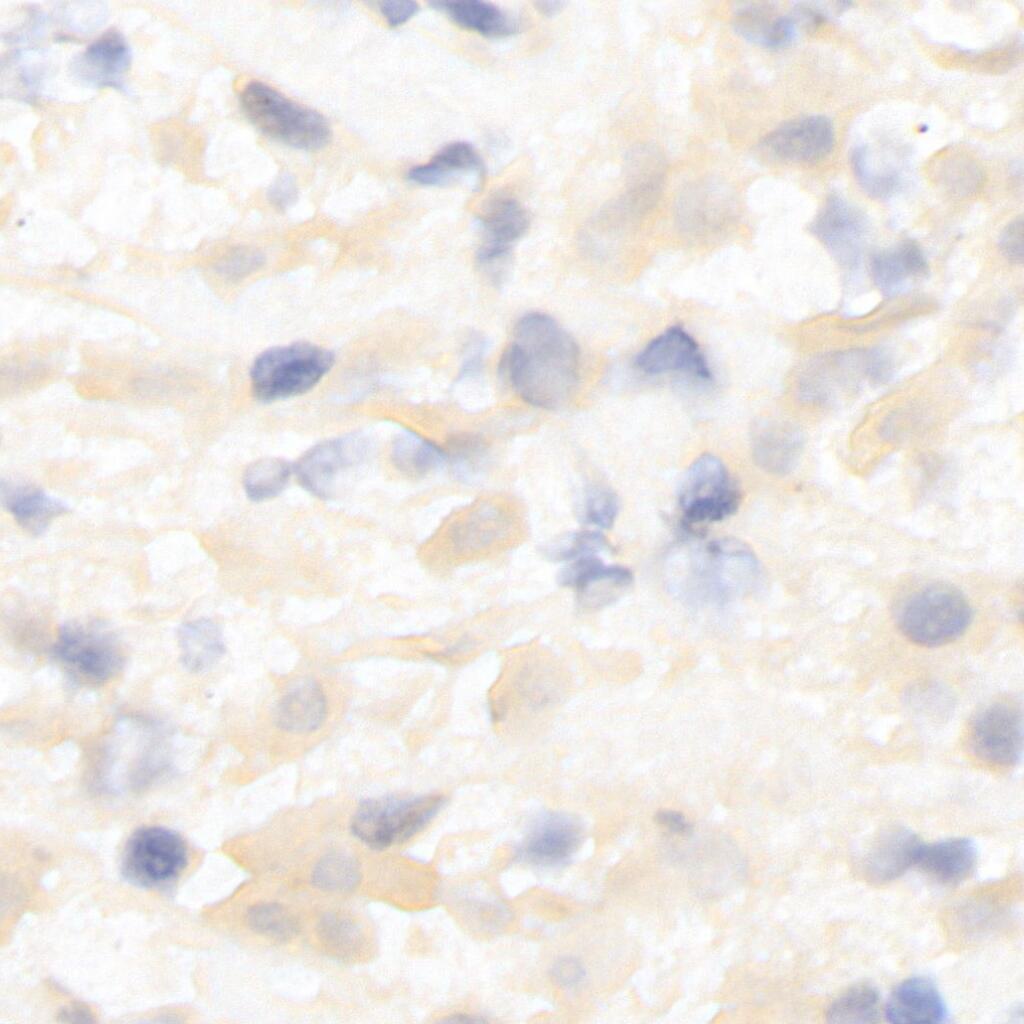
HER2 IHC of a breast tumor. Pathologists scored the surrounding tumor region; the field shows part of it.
Region's HER2 IHC score: 0
Interpretation: negative